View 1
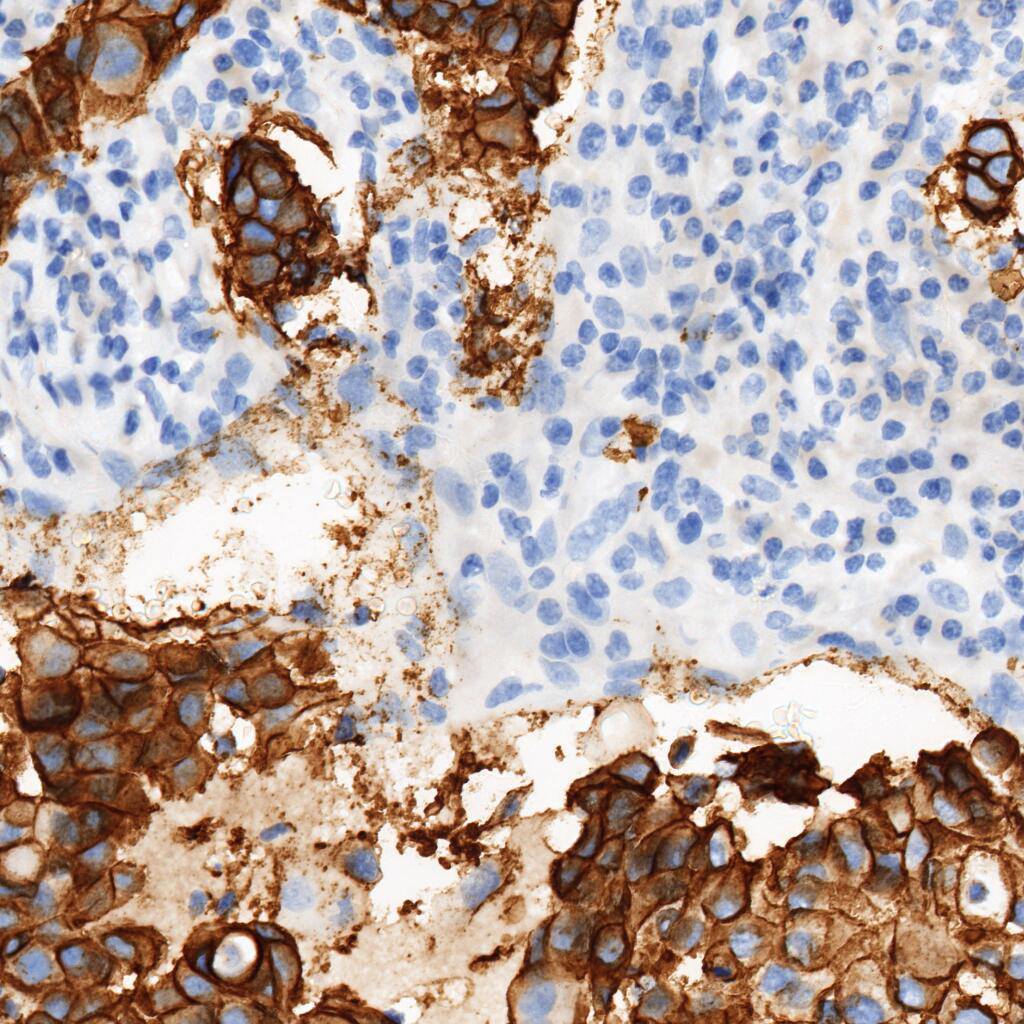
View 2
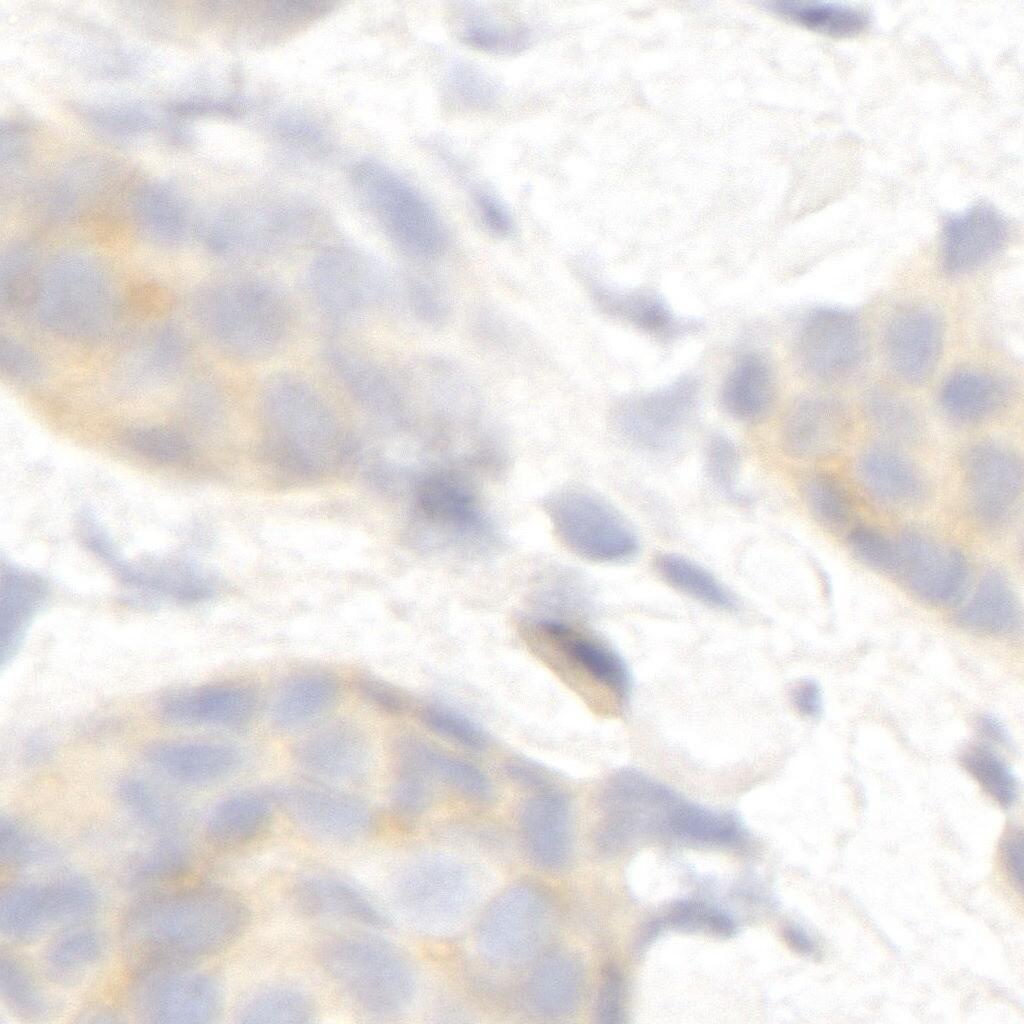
Immunostain for HER2 (ERBB2) on breast carcinoma, high-power view.
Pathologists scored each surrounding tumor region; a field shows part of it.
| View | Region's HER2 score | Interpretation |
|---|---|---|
| 1 | 3+ | positive |
| 2 | 0 | negative |